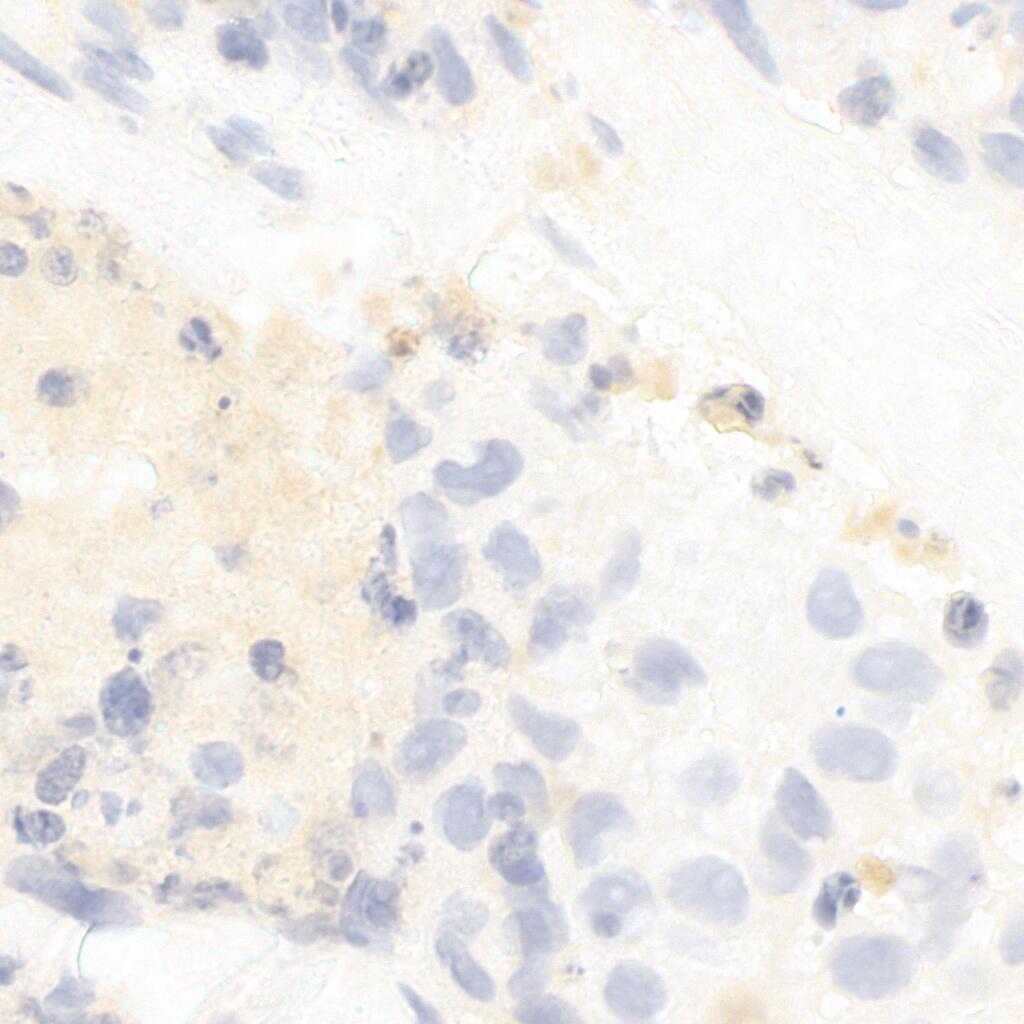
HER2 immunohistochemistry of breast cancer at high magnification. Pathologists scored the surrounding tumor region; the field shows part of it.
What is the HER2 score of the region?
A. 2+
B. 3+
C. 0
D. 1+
C. 0